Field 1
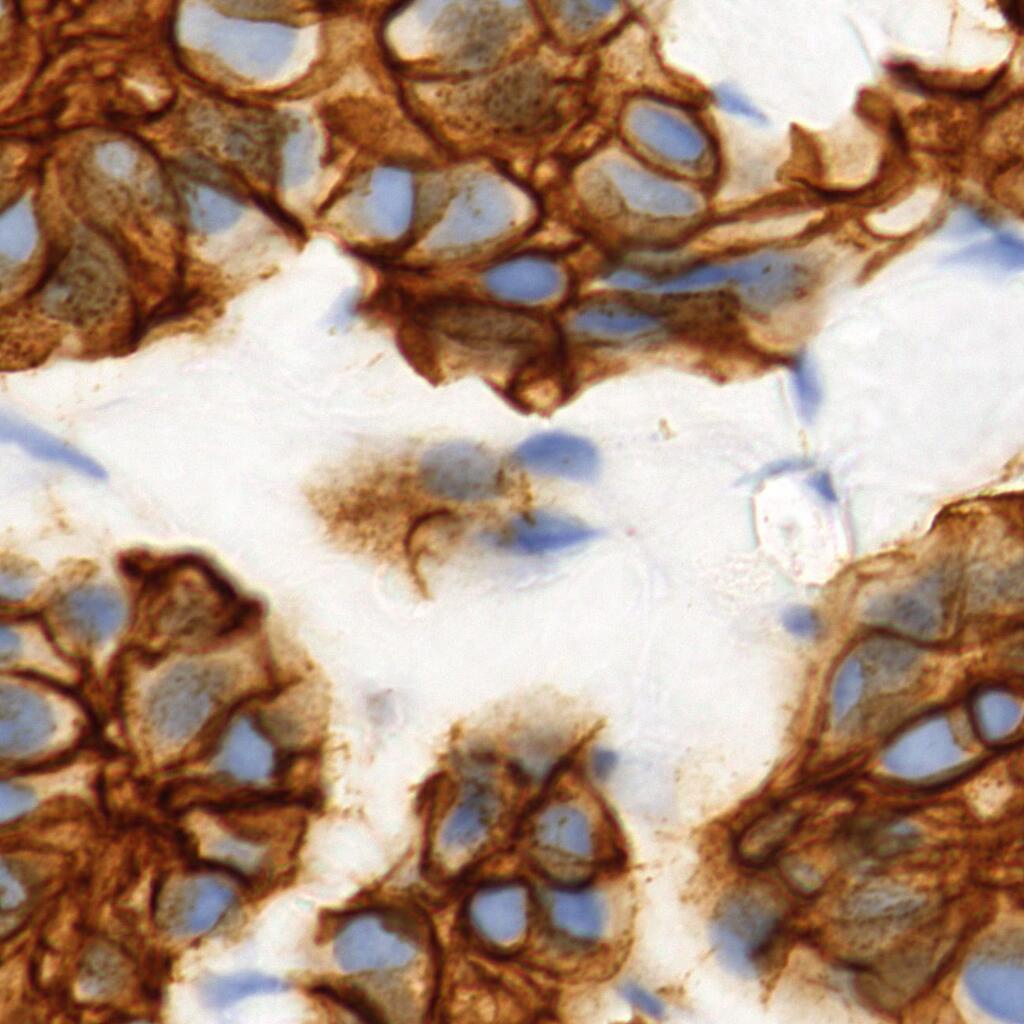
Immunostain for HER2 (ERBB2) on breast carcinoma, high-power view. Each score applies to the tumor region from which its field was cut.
Region's HER2 IHC score: 3+ (positive).
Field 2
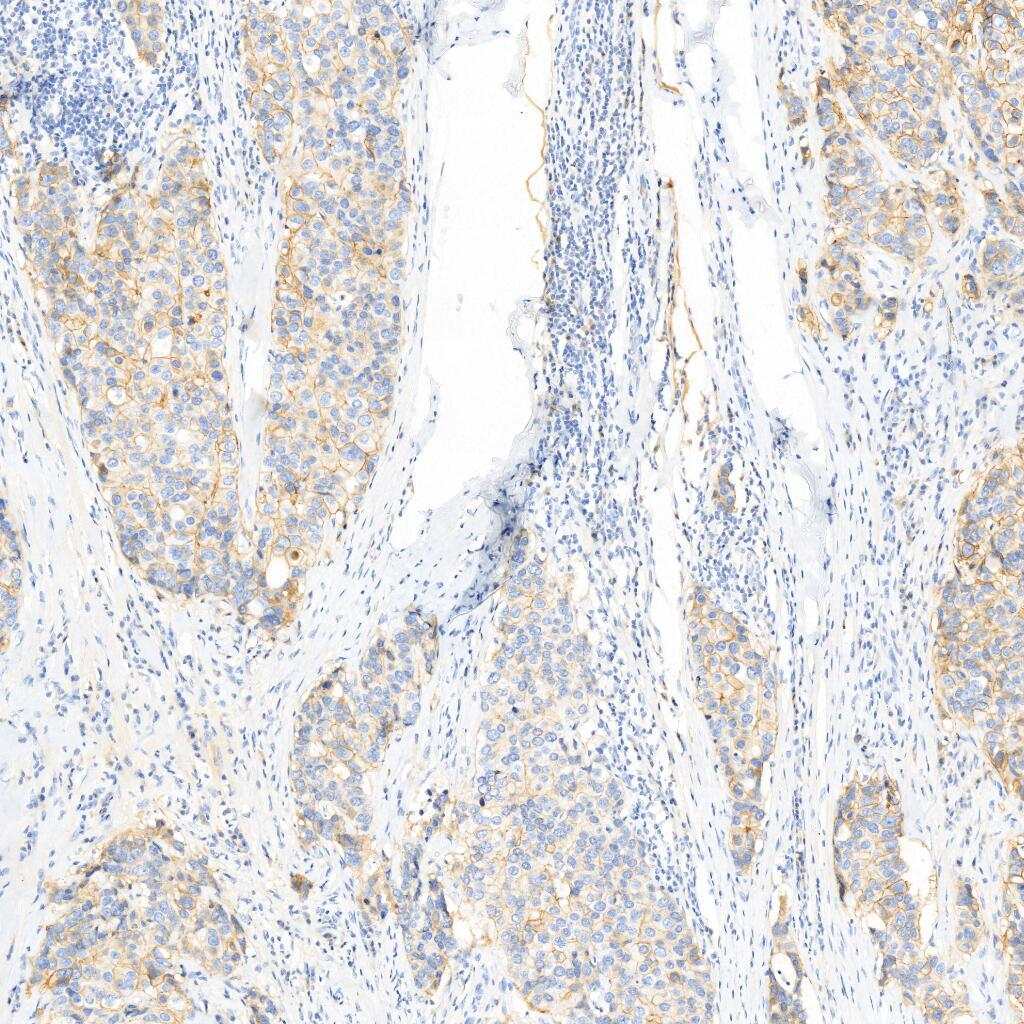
The region scores 2+, which is equivocal.